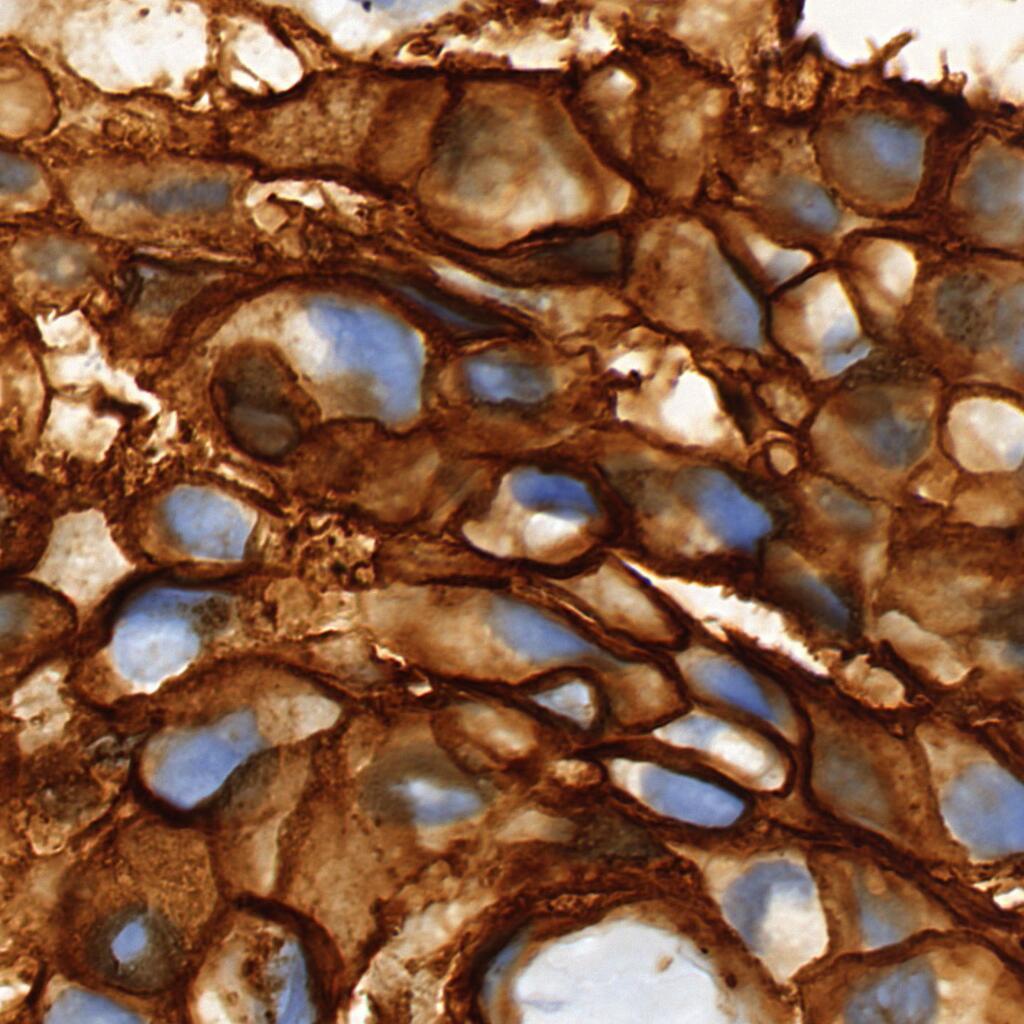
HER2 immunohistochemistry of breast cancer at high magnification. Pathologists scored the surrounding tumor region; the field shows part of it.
The region scores 3+, which is positive.